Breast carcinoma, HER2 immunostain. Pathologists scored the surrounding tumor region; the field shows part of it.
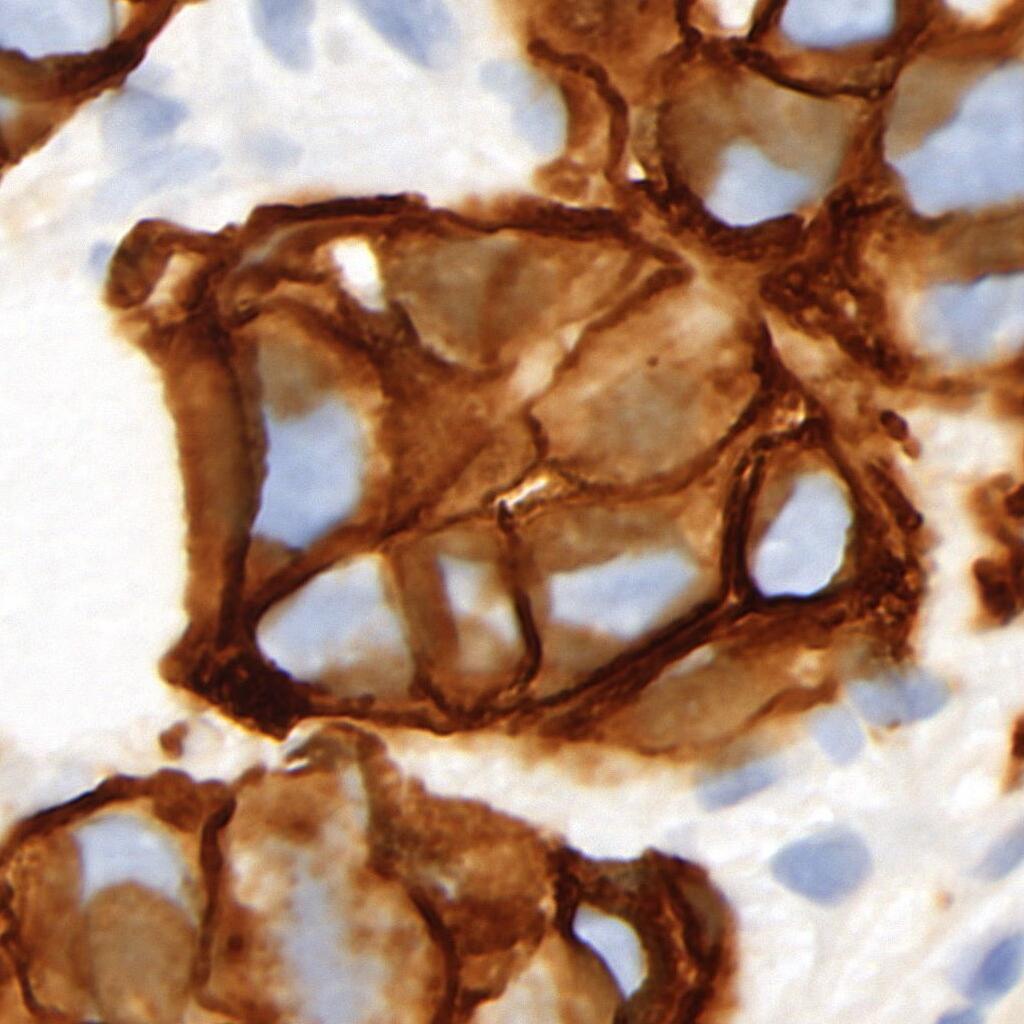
Region's HER2 IHC score: 3+ (positive).